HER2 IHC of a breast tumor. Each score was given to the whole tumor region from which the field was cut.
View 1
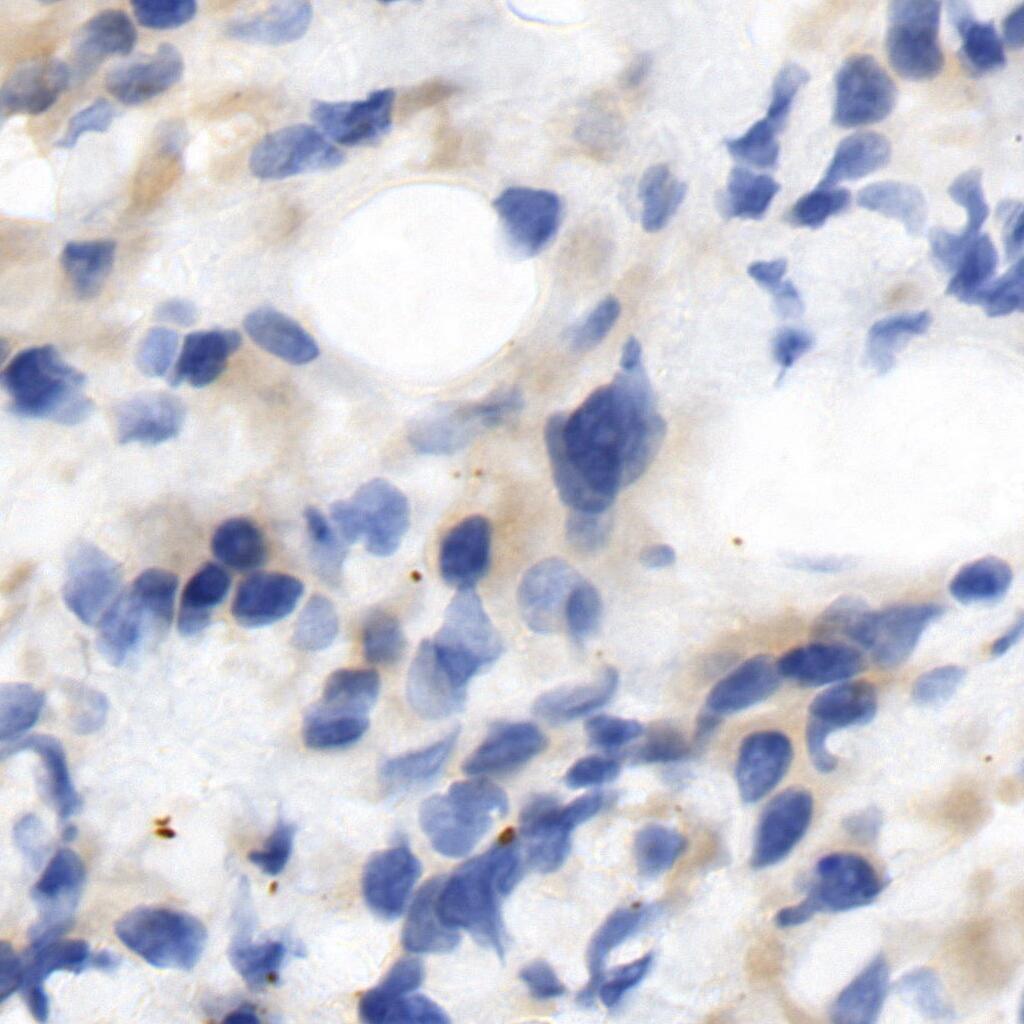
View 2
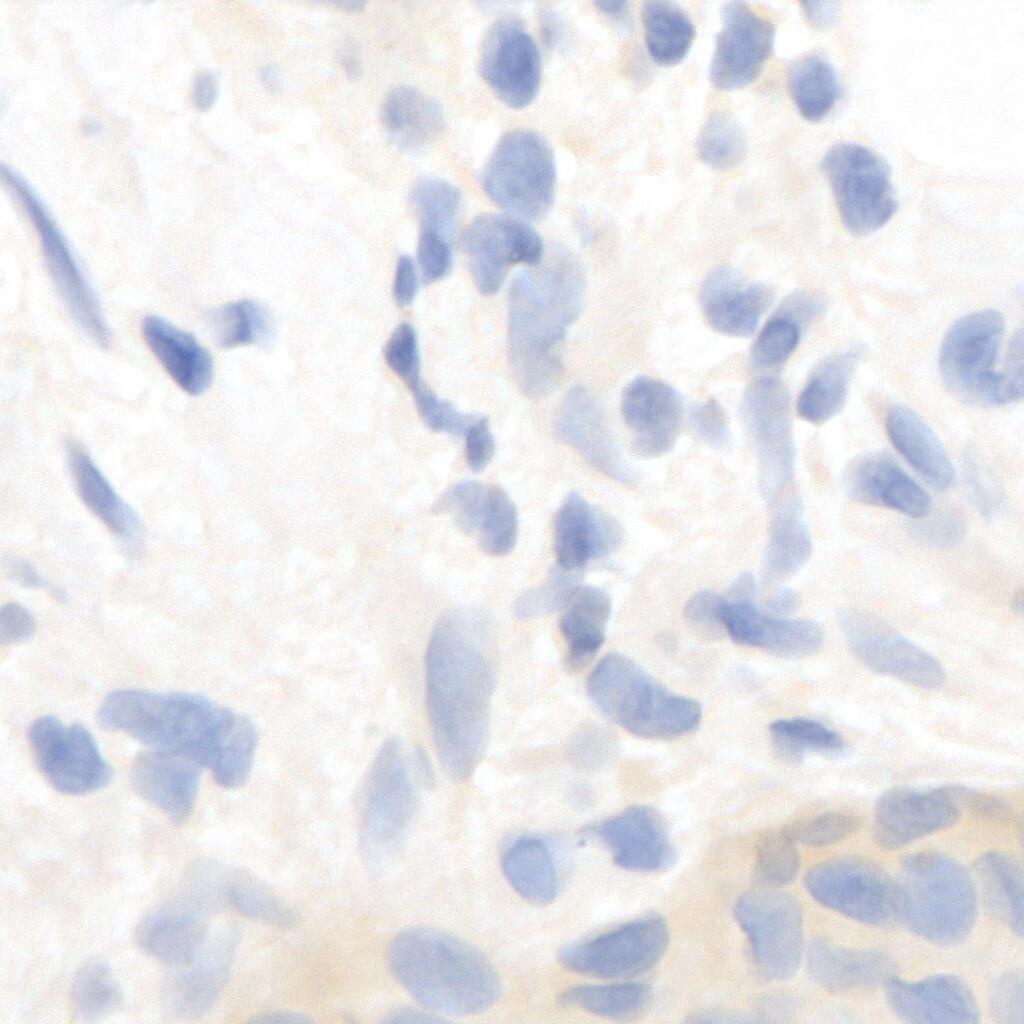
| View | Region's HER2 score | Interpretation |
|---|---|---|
| 1 | 0 | negative |
| 2 | 0 | negative |